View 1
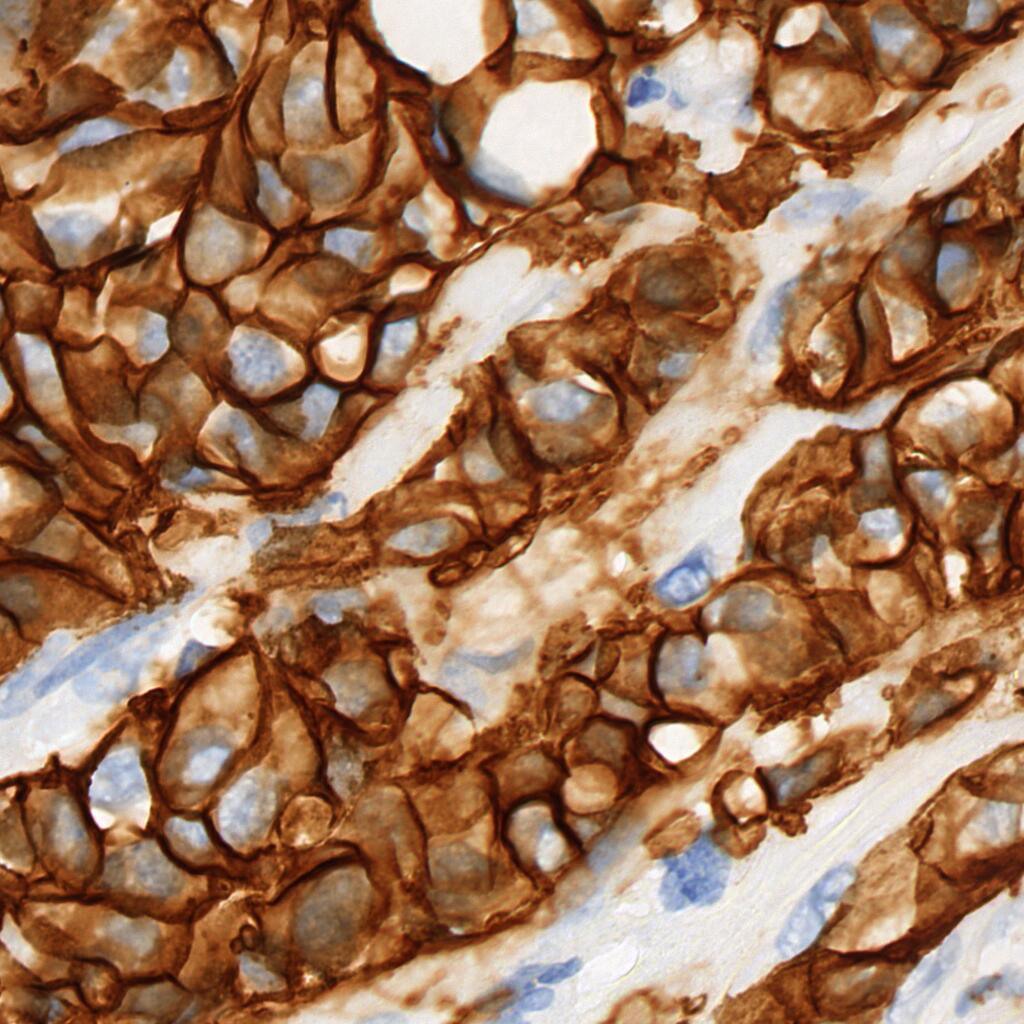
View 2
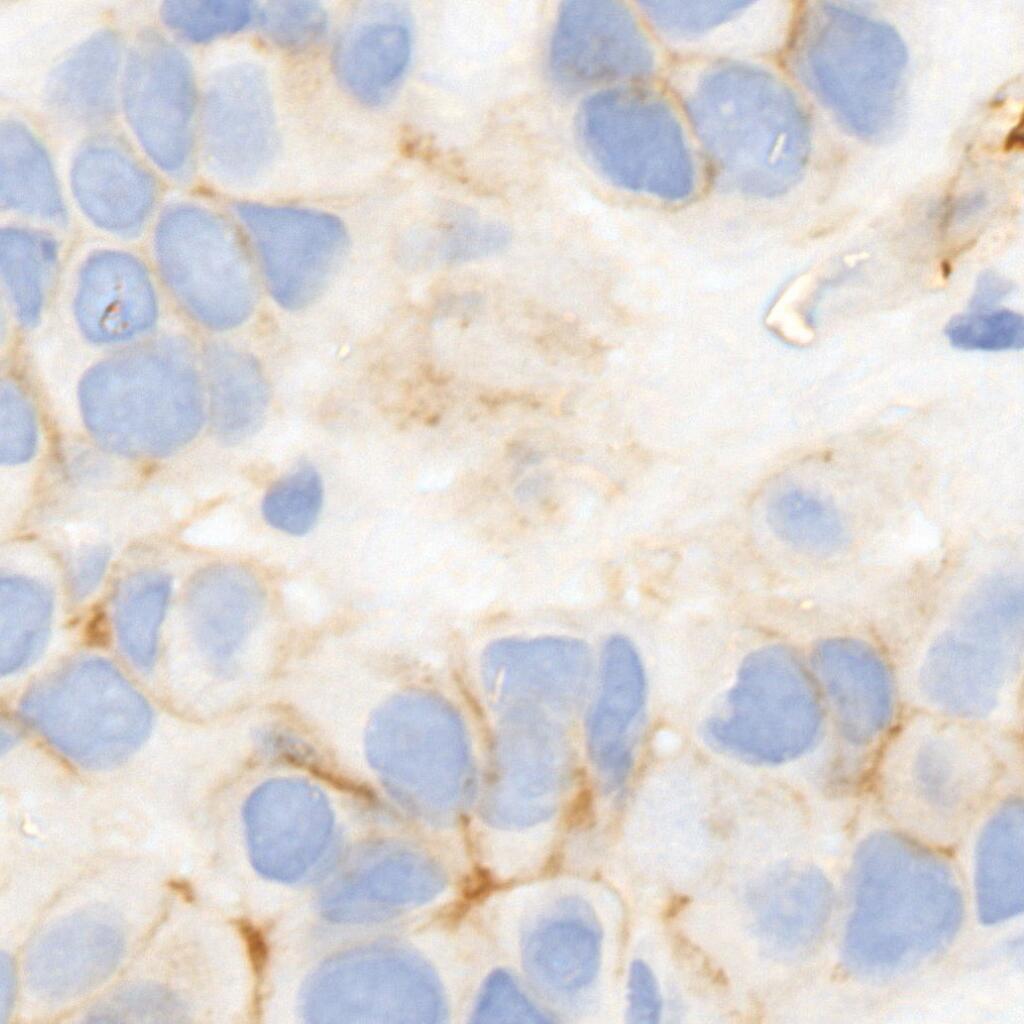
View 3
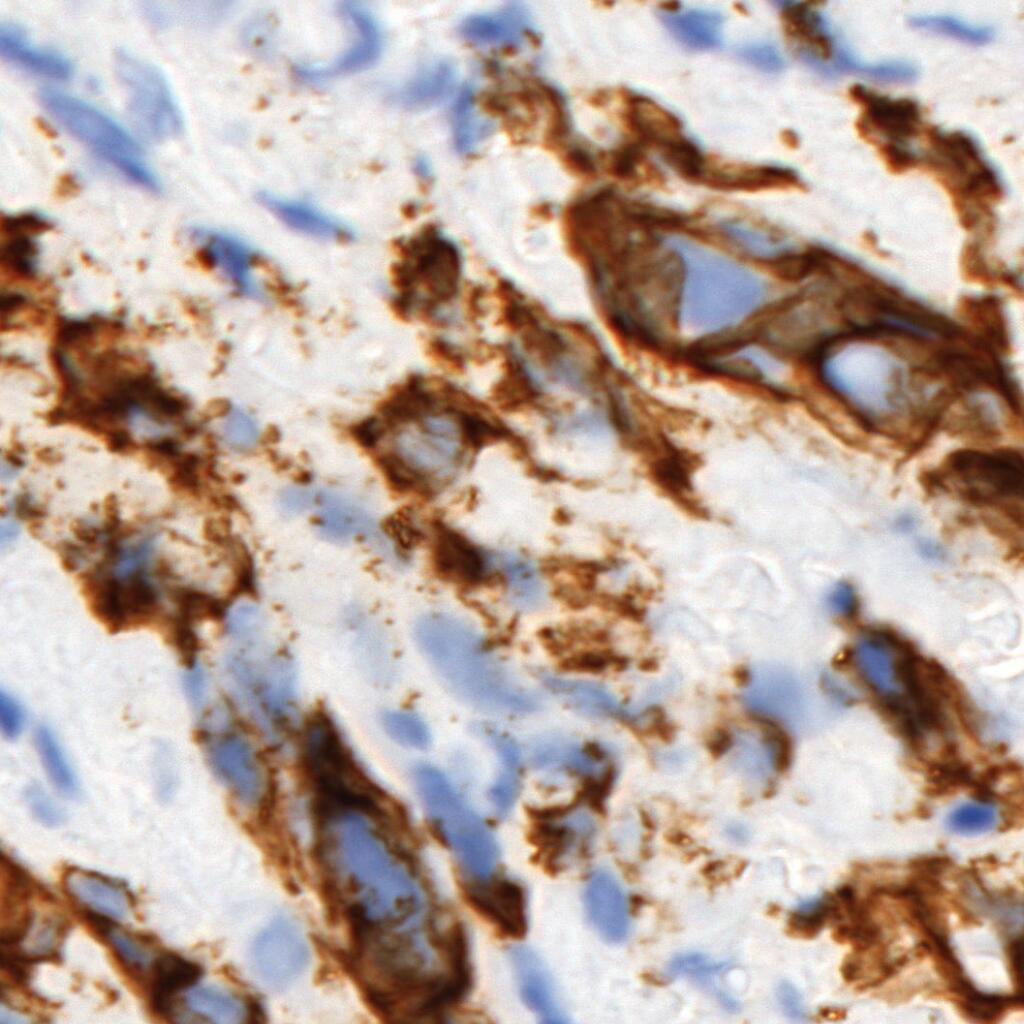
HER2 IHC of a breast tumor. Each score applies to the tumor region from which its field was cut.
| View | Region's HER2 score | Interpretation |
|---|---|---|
| 1 | 3+ | positive |
| 2 | 1+ | negative |
| 3 | 3+ | positive |